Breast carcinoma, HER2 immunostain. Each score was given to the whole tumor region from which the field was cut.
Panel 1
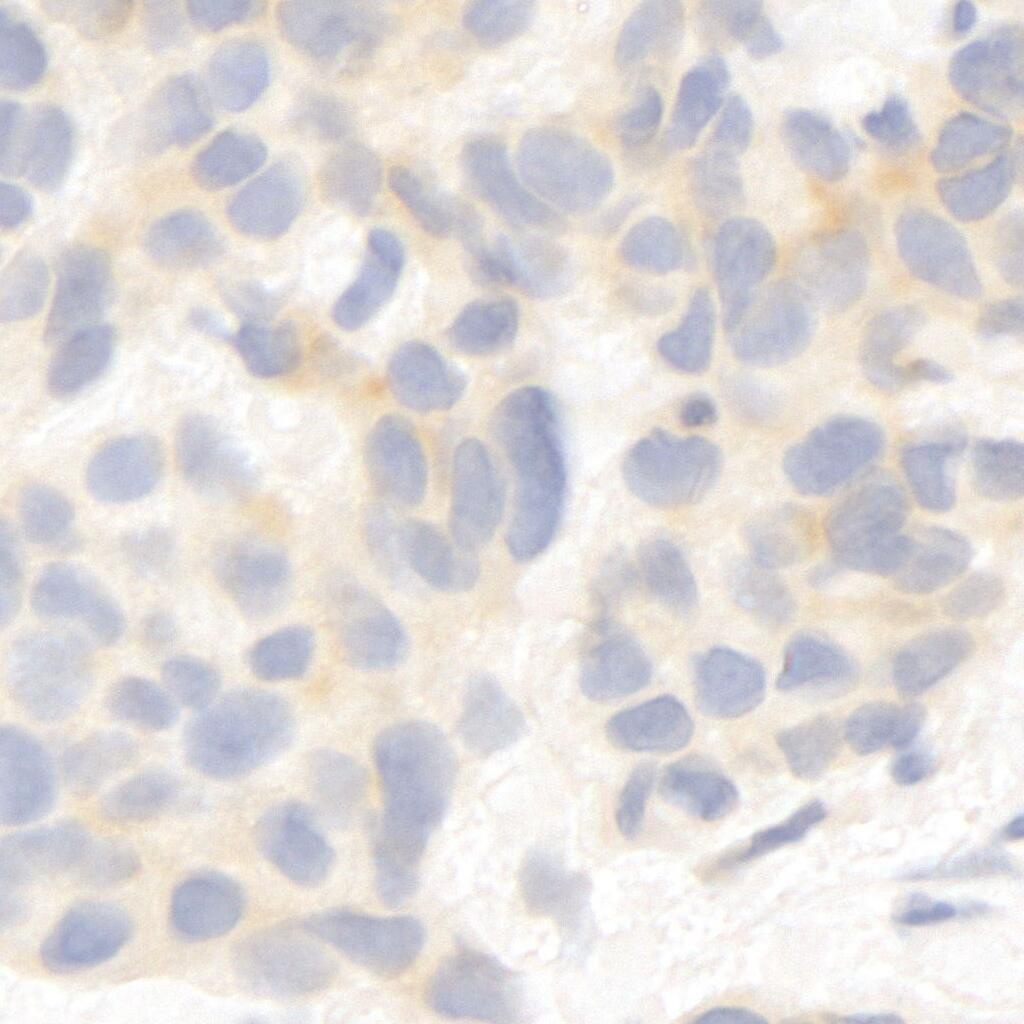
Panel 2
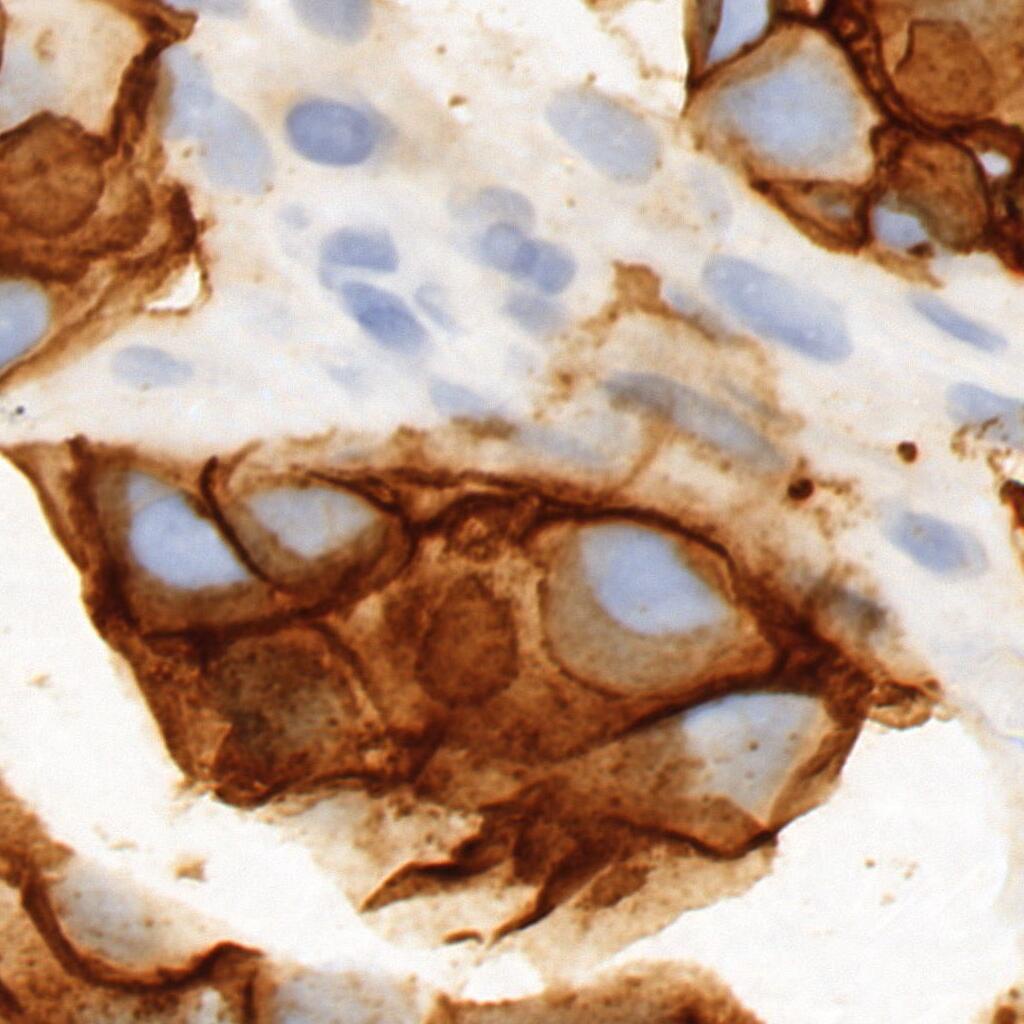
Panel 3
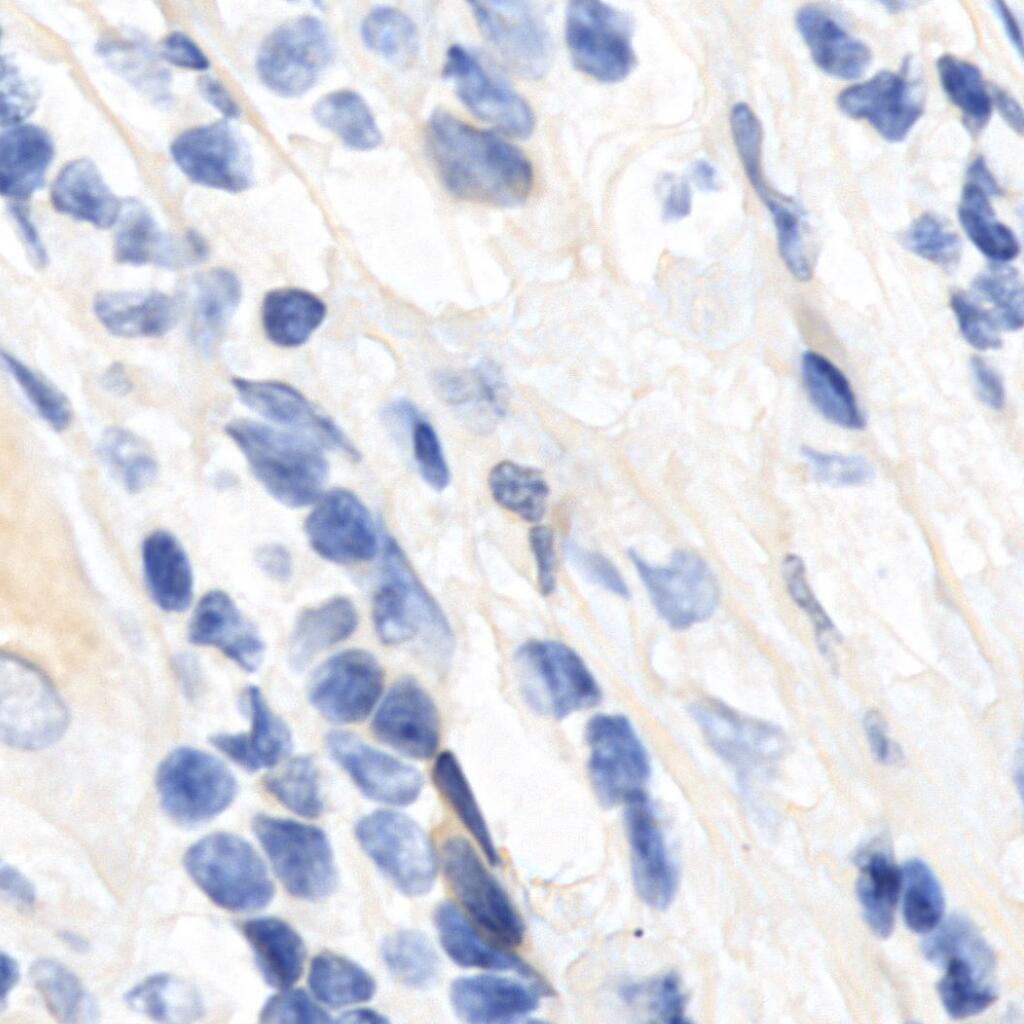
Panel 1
Region's HER2 IHC score: 0, negative. One field does not decide a patient's score, which is read over all tumor cells in the specimen.
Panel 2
The region is positive for HER2 by immunohistochemistry (score 3+).
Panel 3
HER2 score of the region: 0 (negative).